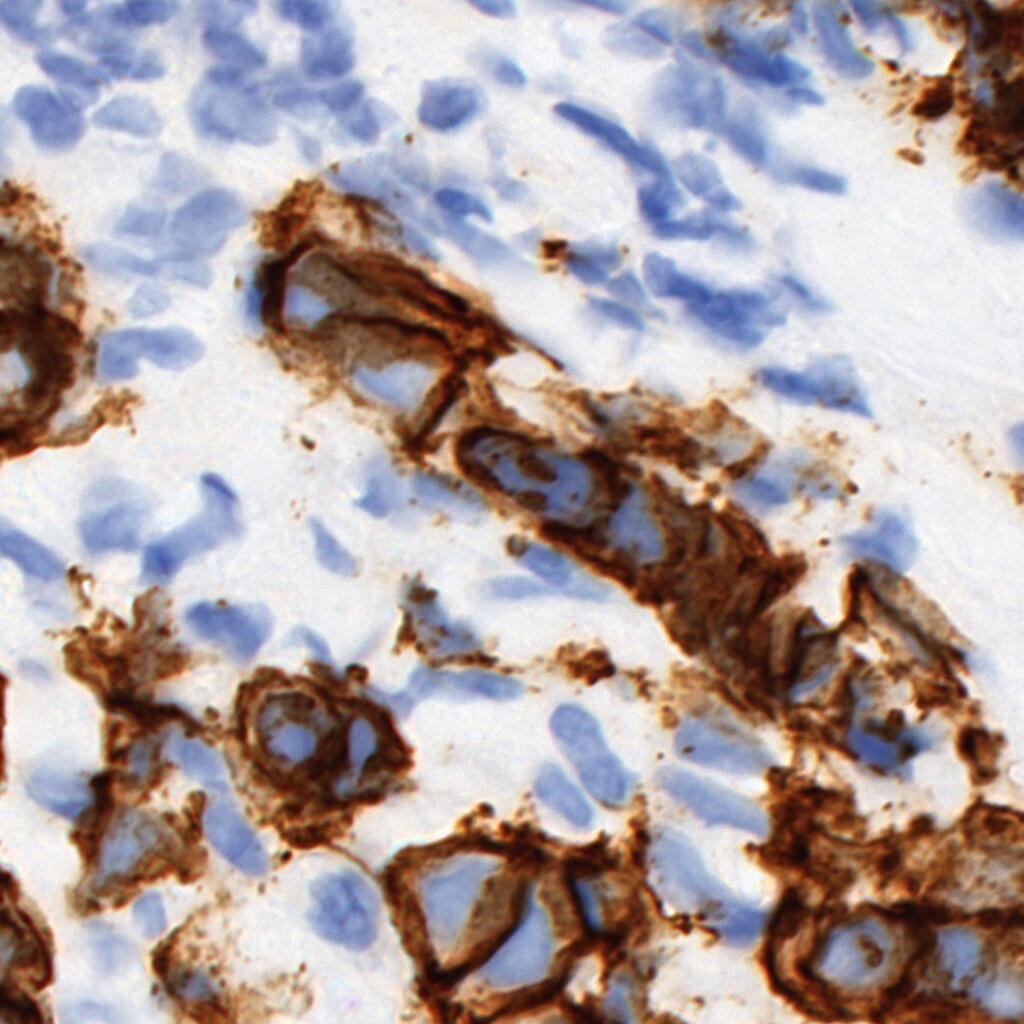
Breast cancer tissue stained for HER2.
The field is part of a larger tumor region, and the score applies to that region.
The region scores 3+, a score defined as intense, complete circumferential membrane staining in over 10% of tumor cells. The result is positive. One field does not decide a patient's score, which is read over all tumor cells in the specimen.